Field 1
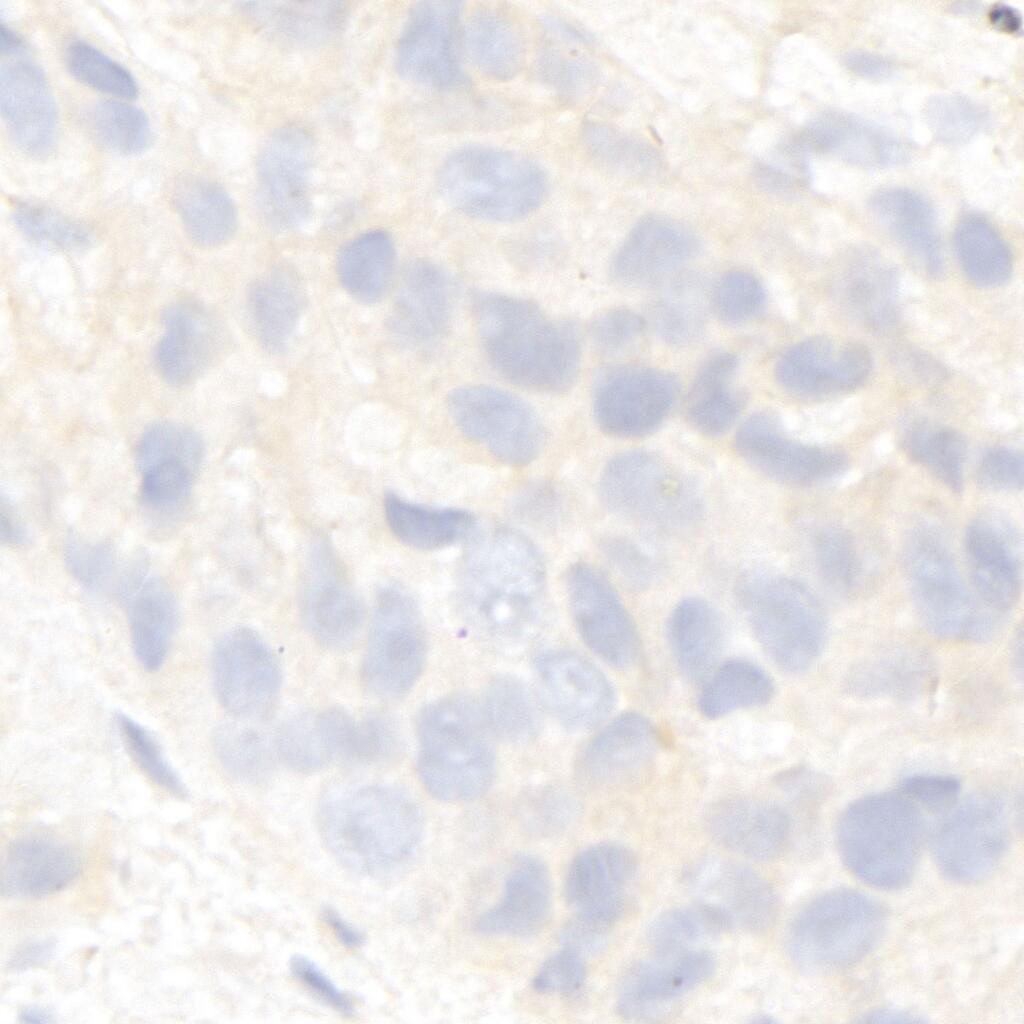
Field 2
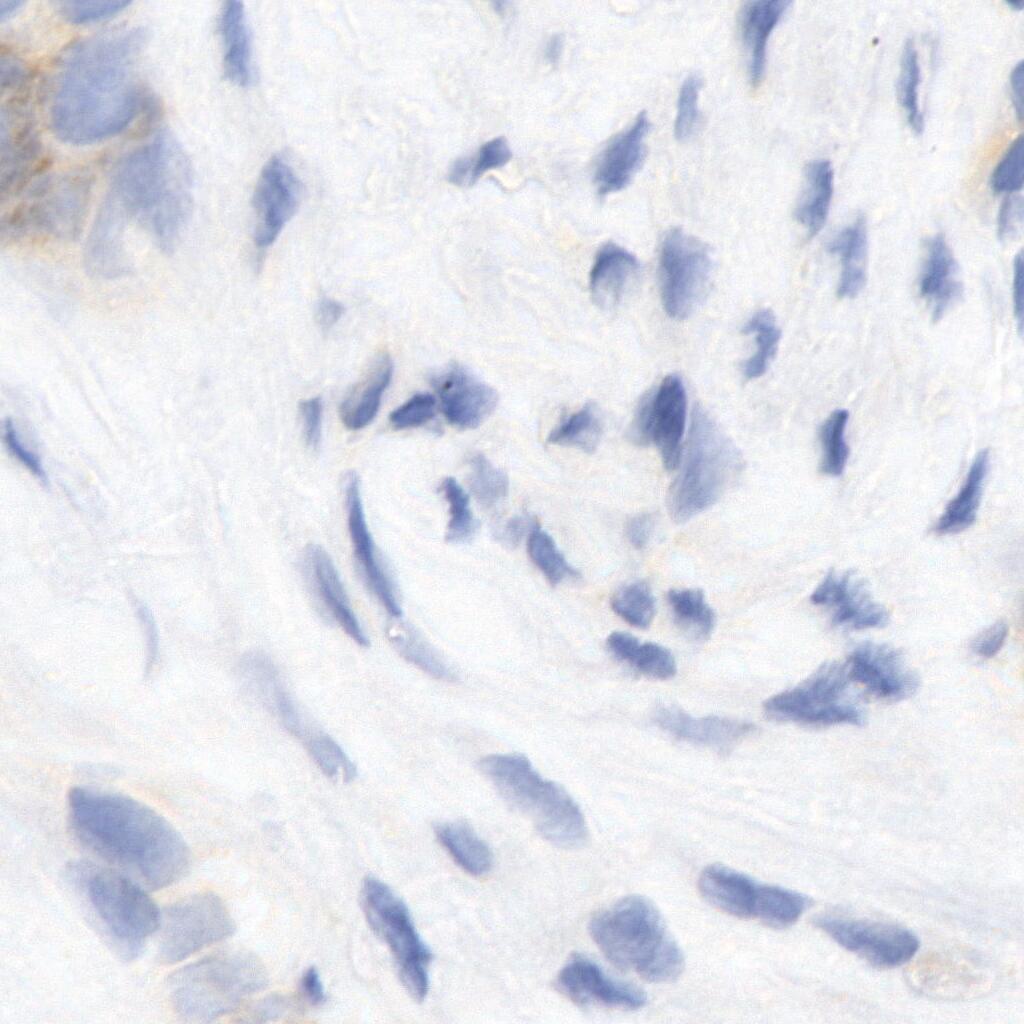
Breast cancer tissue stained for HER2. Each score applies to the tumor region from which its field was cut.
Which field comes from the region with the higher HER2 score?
The region of Field 2 (1+) scores higher than the region of Field 1 (0).
Field 1: negative.
Field 2: negative.